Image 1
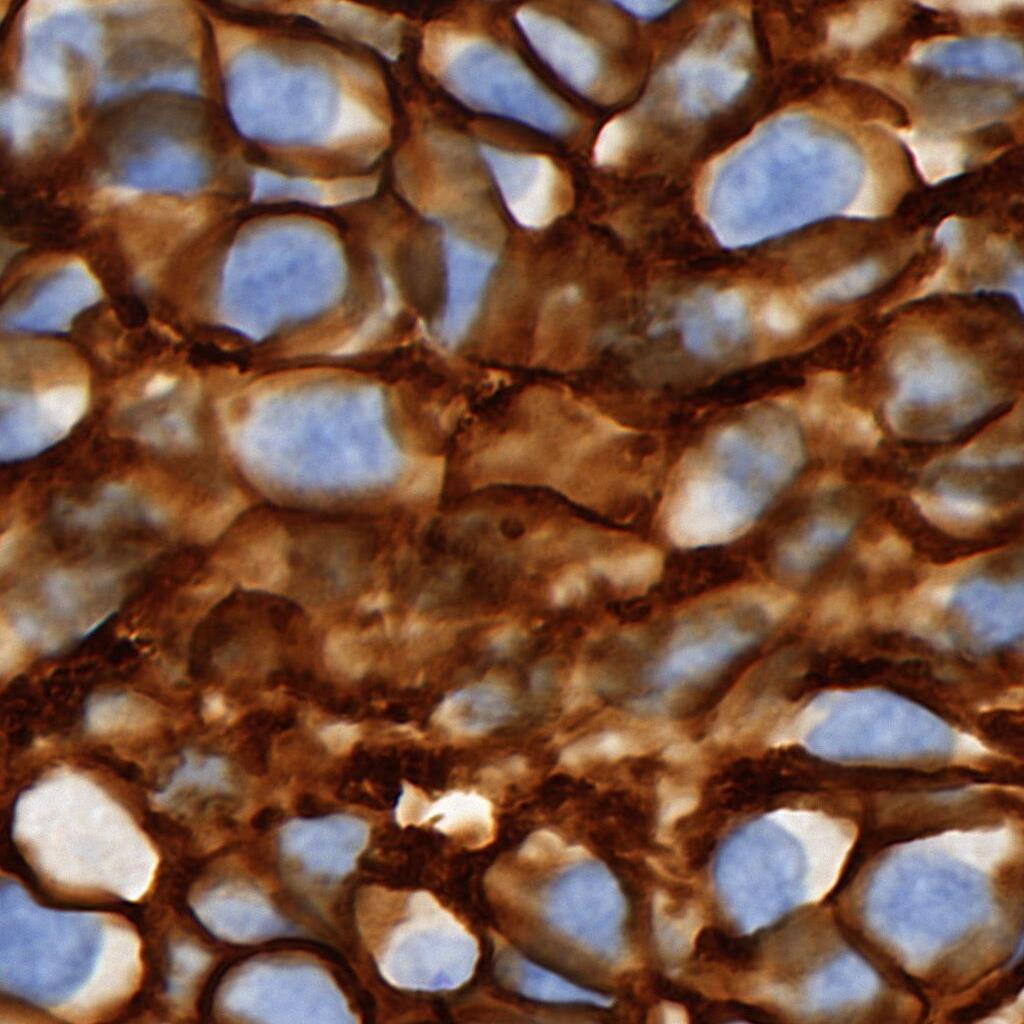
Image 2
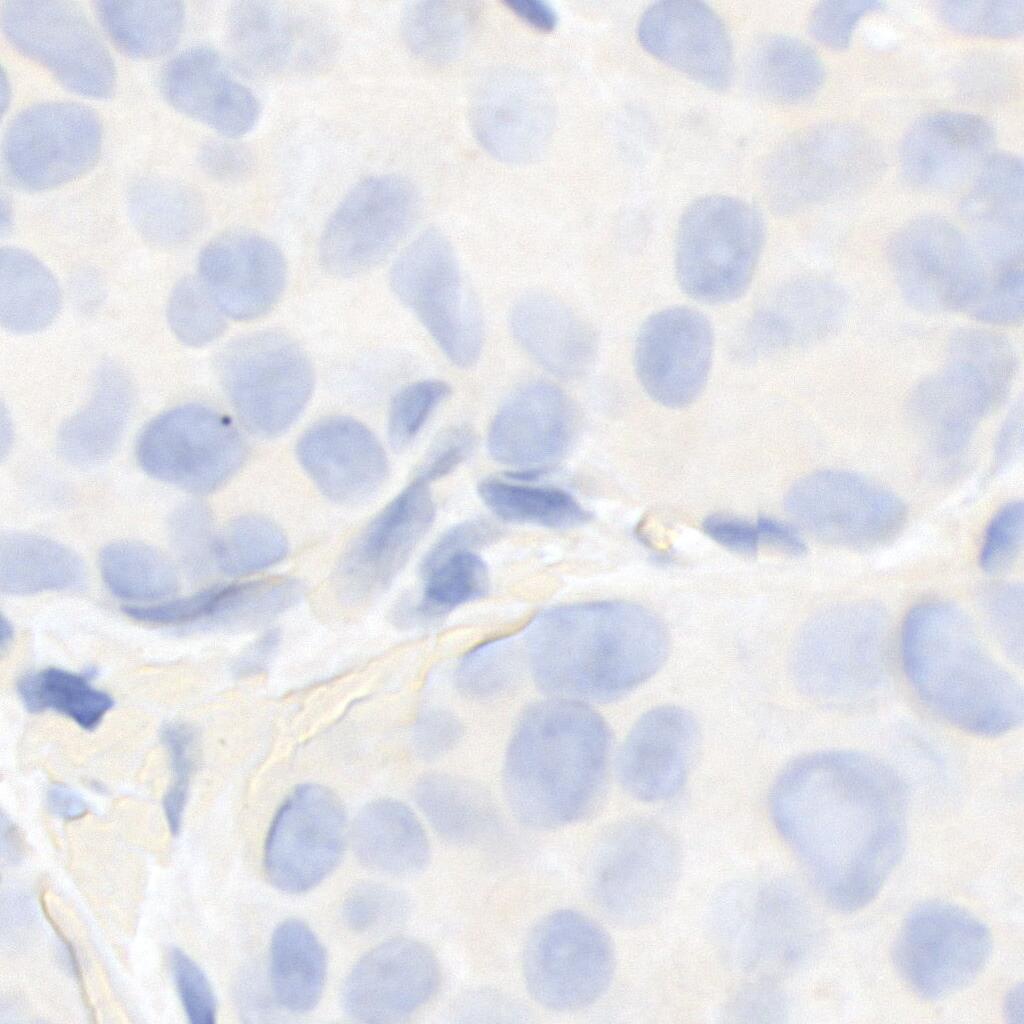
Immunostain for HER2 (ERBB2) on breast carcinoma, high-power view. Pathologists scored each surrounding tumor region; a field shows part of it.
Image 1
The region scores 3+, which is positive.
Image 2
HER2 score of the region: 0, negative.